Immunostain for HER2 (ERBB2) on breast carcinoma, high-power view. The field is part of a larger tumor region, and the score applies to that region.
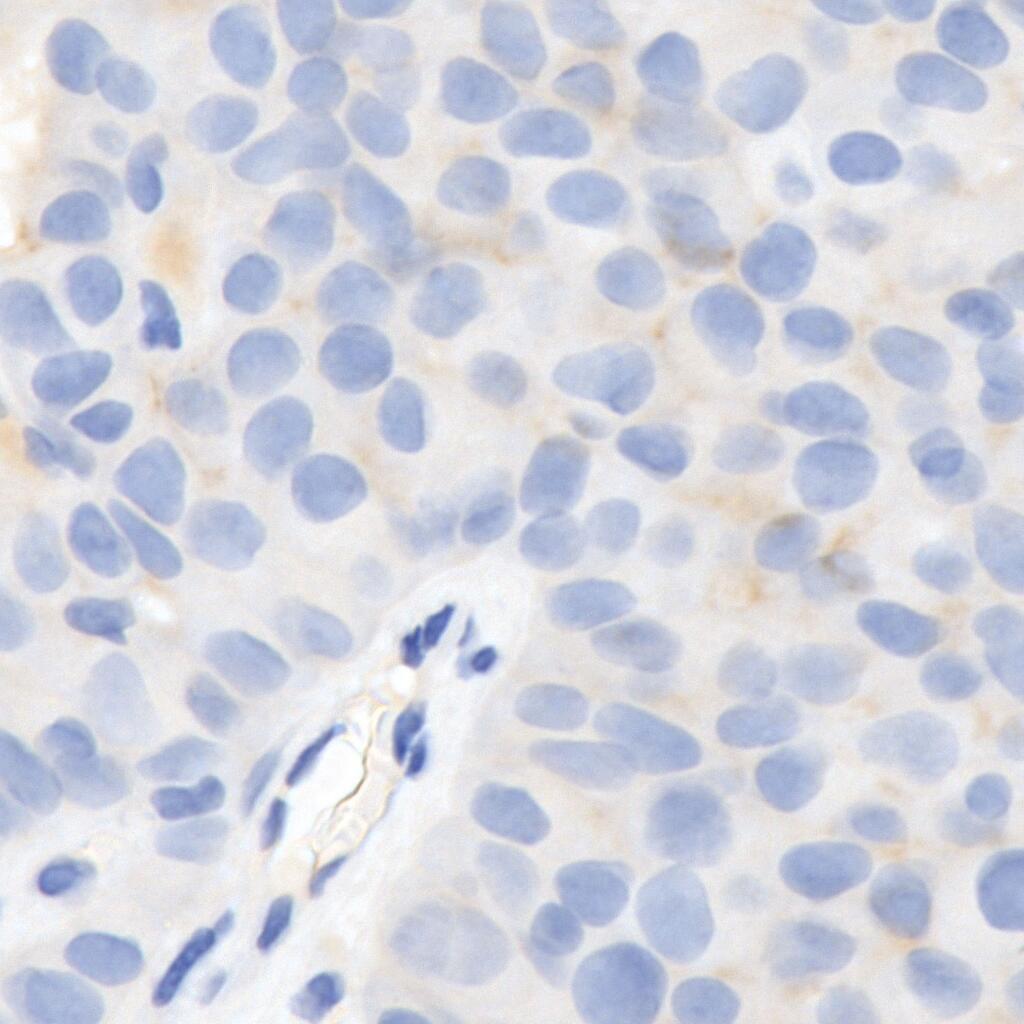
IHC score of the tumor region: 0
Interpretation: negative